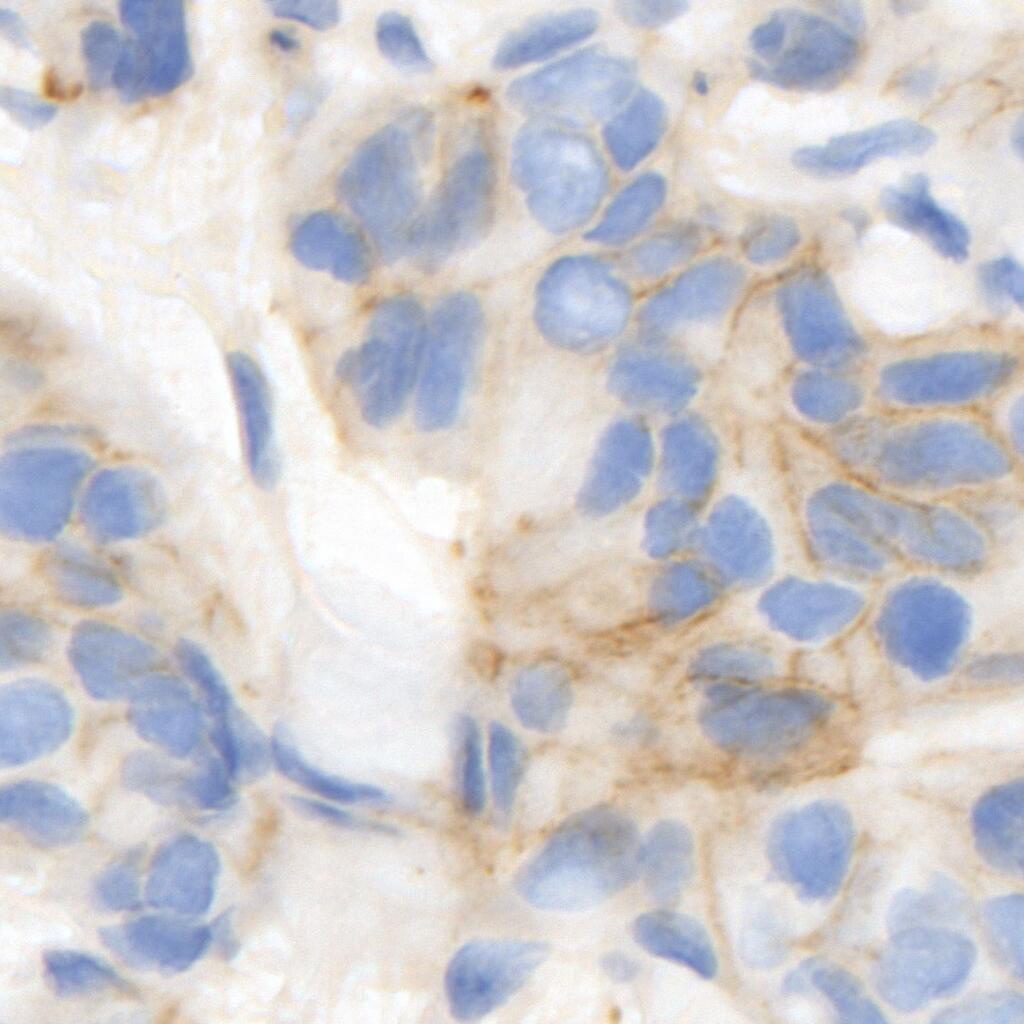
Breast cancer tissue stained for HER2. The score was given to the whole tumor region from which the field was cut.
The region scores 1+, a score defined as faint or weak, incomplete membrane staining. The result is negative.